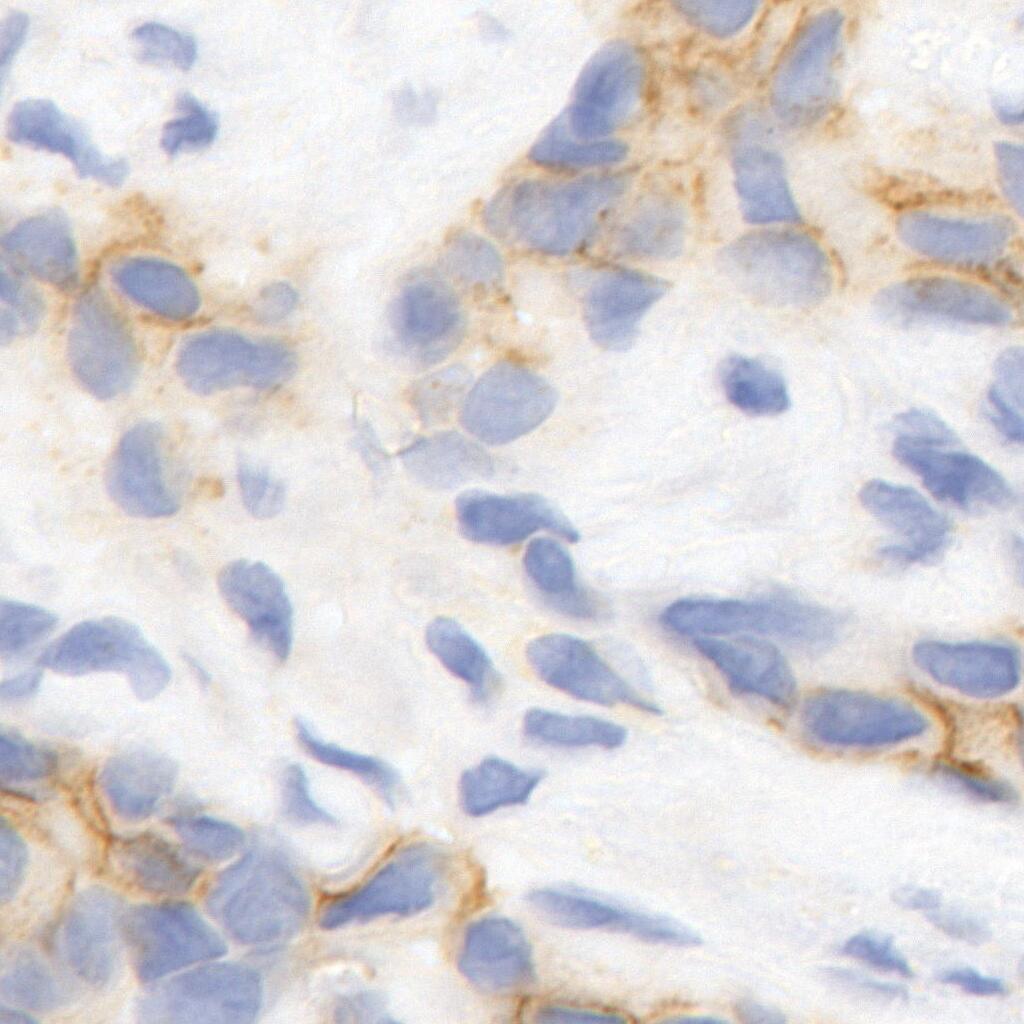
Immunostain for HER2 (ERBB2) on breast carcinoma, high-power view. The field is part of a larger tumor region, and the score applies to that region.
The region scores 1+, a score defined as faint or weak, incomplete membrane staining. The result is negative.